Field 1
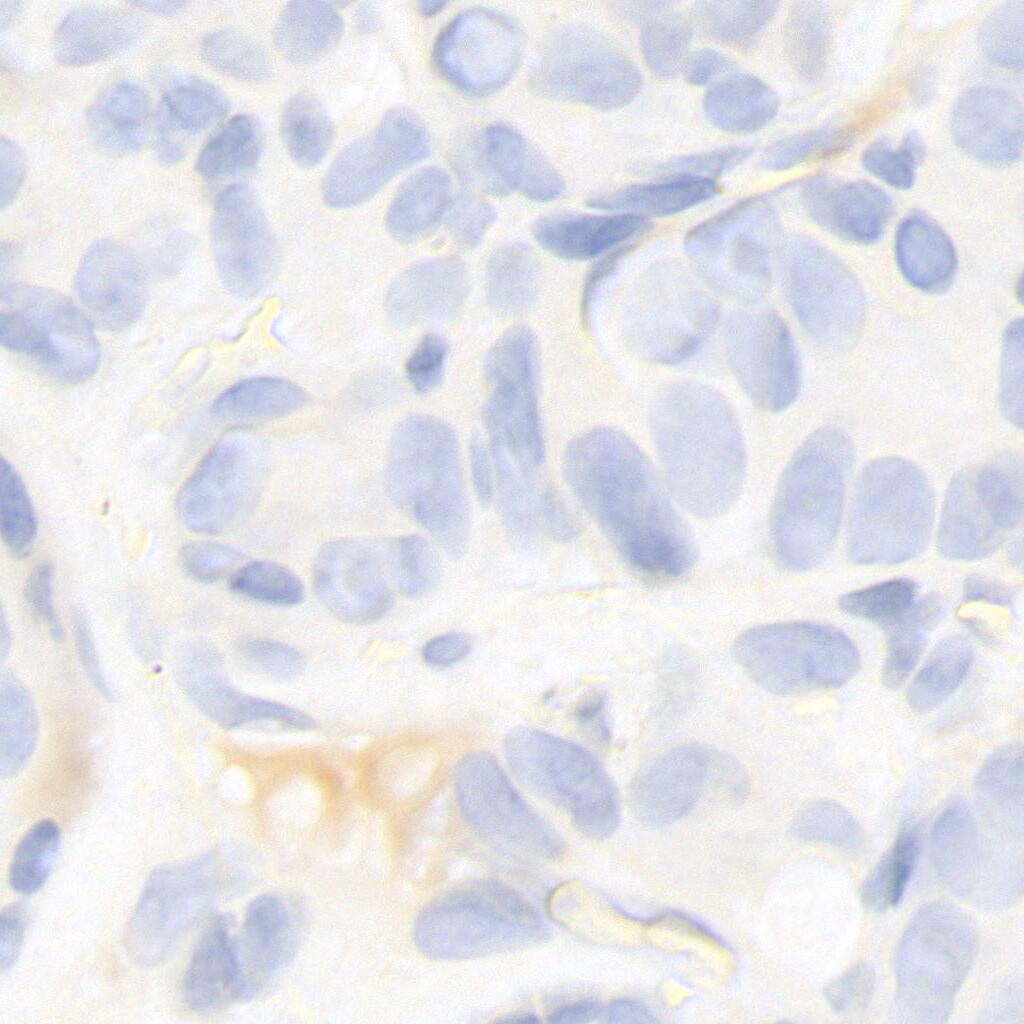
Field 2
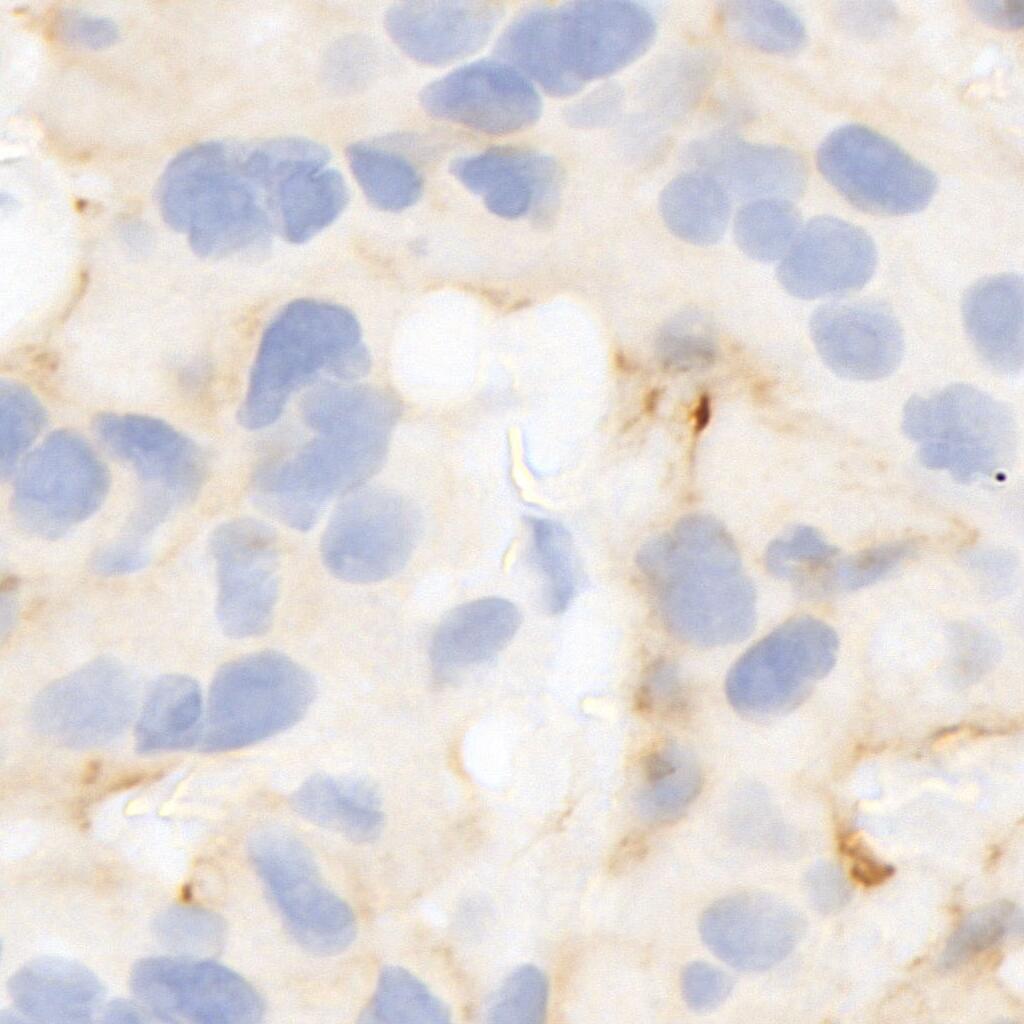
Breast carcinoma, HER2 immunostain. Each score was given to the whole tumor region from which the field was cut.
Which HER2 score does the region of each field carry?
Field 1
The region is negative for HER2 by immunohistochemistry (score 0).
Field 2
HER2 score of the region: 1+, negative. This score means faint or weak, incomplete membrane staining.